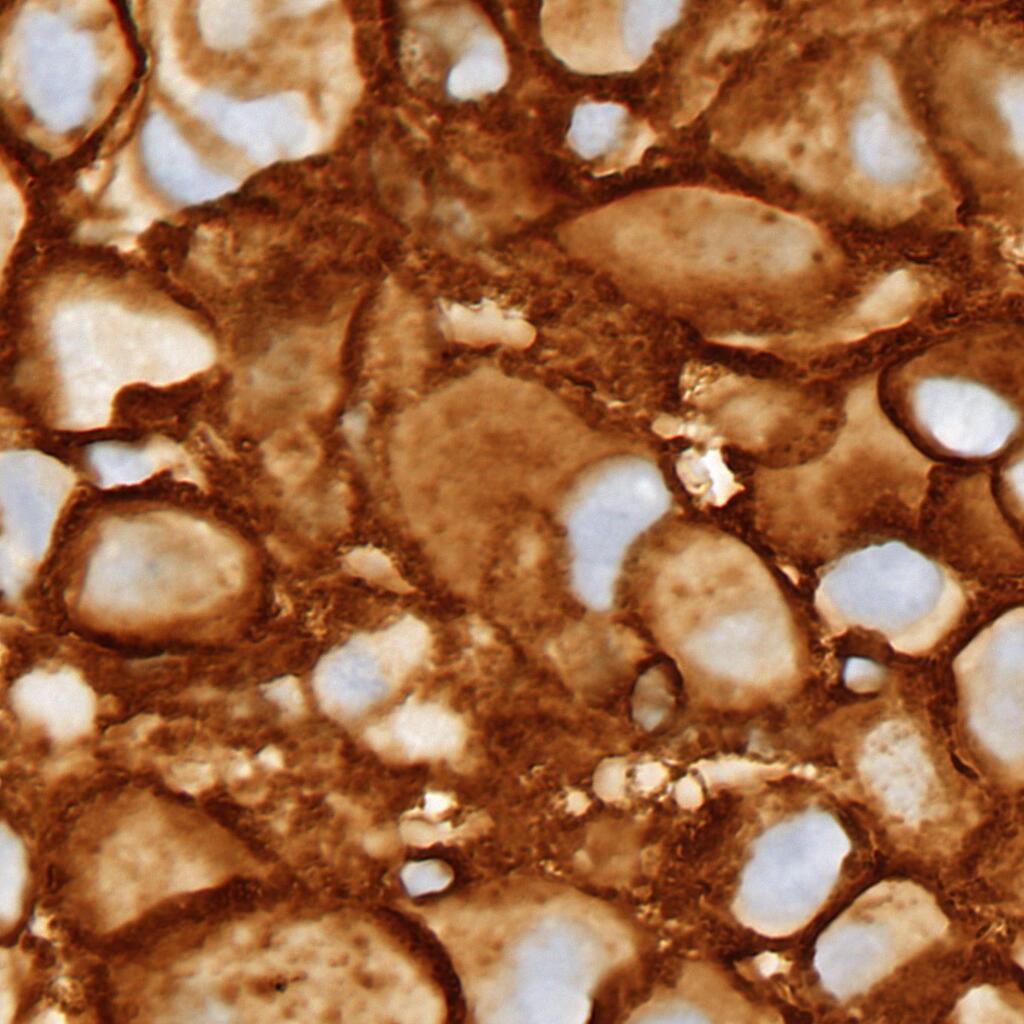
HER2 IHC of a breast tumor.
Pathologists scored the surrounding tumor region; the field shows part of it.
The region scores 3+, which is positive.